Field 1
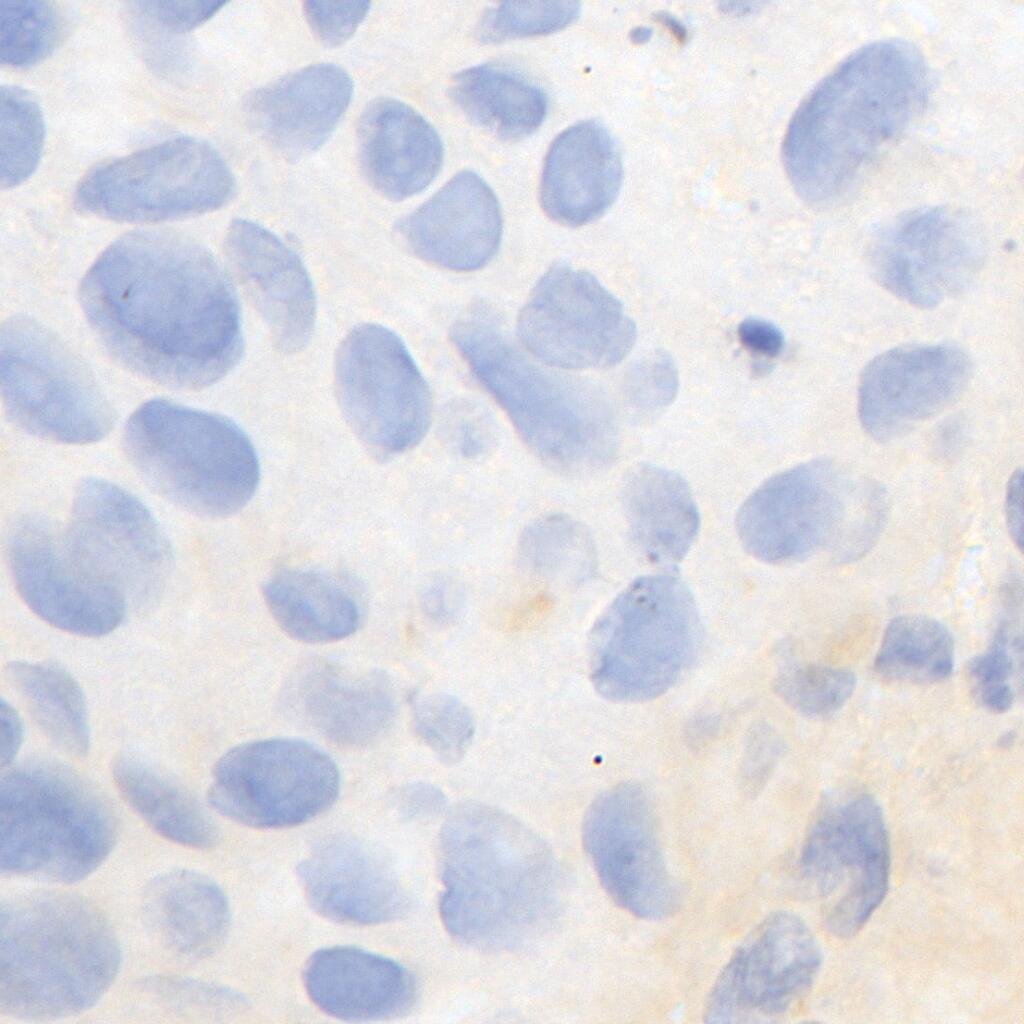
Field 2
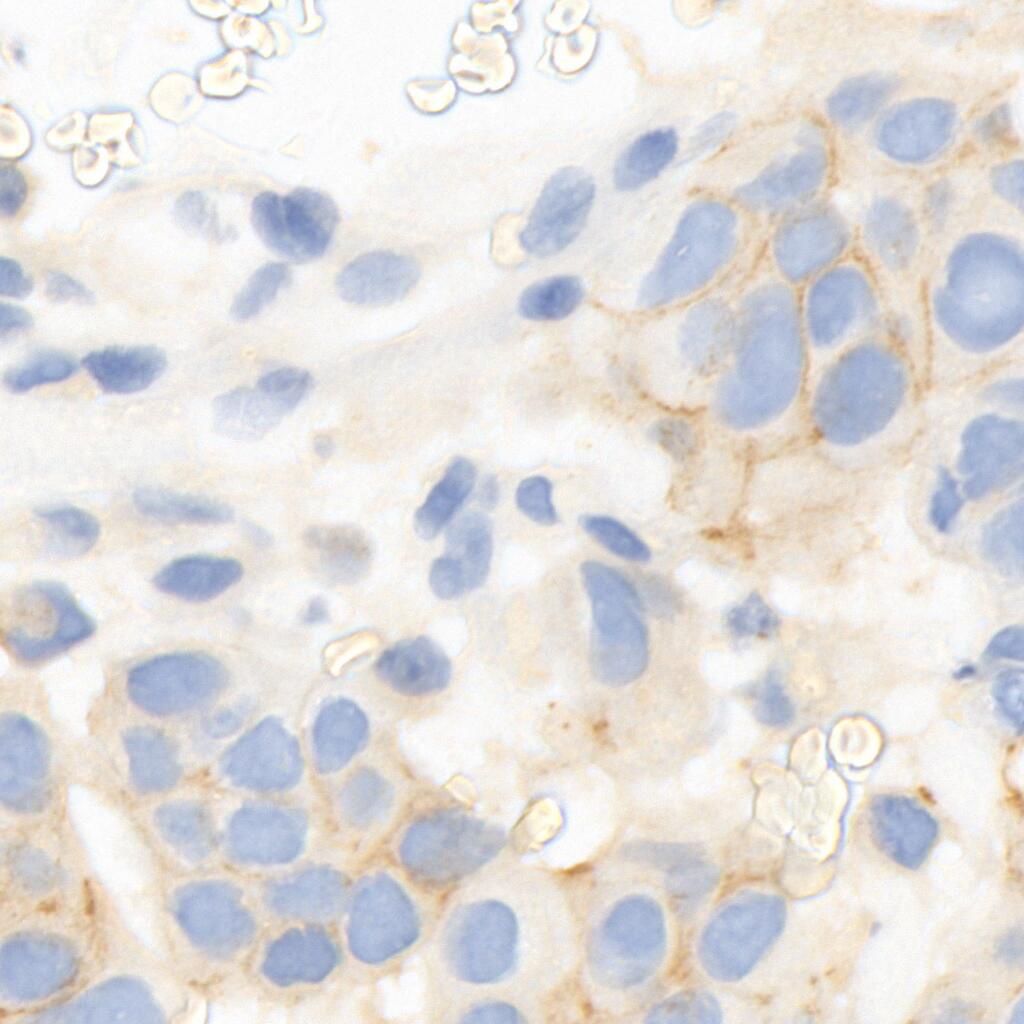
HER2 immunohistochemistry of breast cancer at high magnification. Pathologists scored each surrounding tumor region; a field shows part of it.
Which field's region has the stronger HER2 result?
The region of Field 2 (1+) scores higher than the region of Field 1 (0).
Field 1: negative.
Field 2: negative.